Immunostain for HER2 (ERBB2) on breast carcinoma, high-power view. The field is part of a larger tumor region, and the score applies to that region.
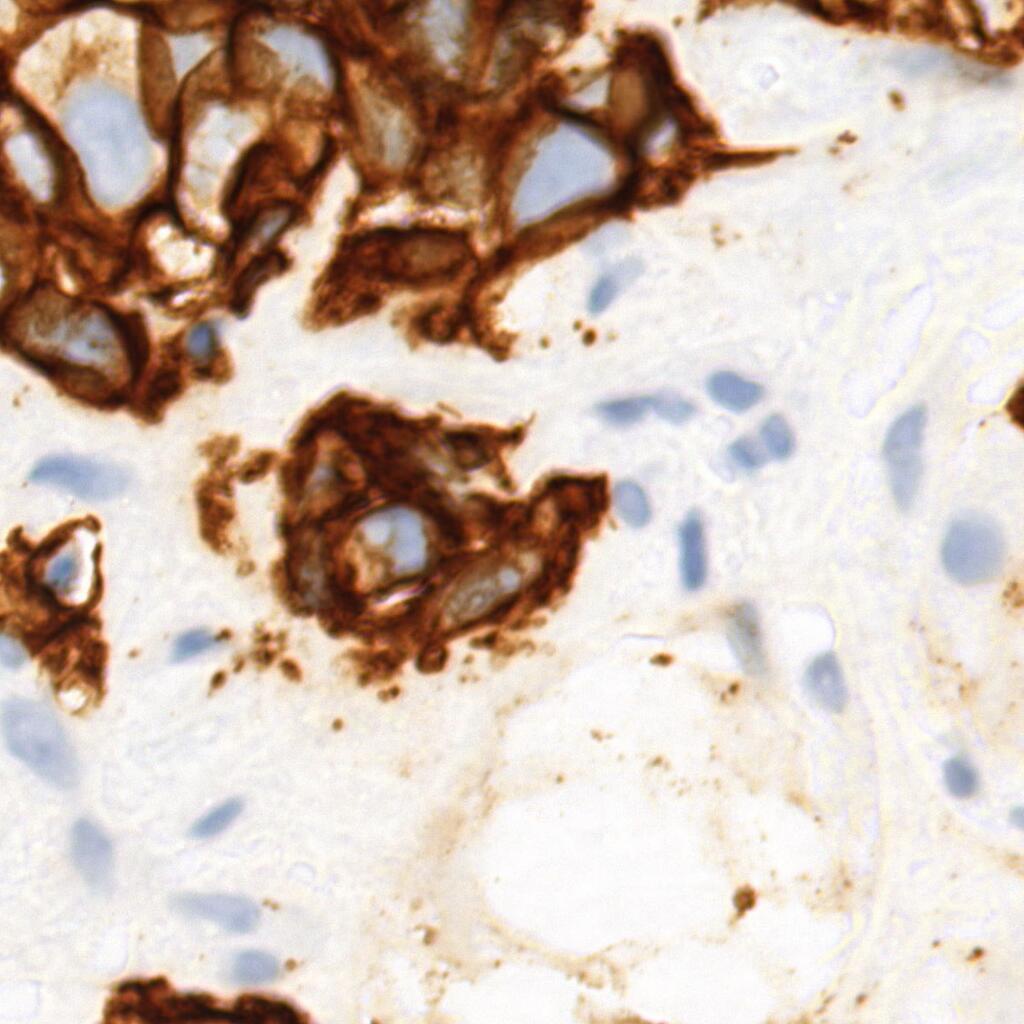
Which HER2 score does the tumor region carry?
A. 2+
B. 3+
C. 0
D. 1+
B. 3+